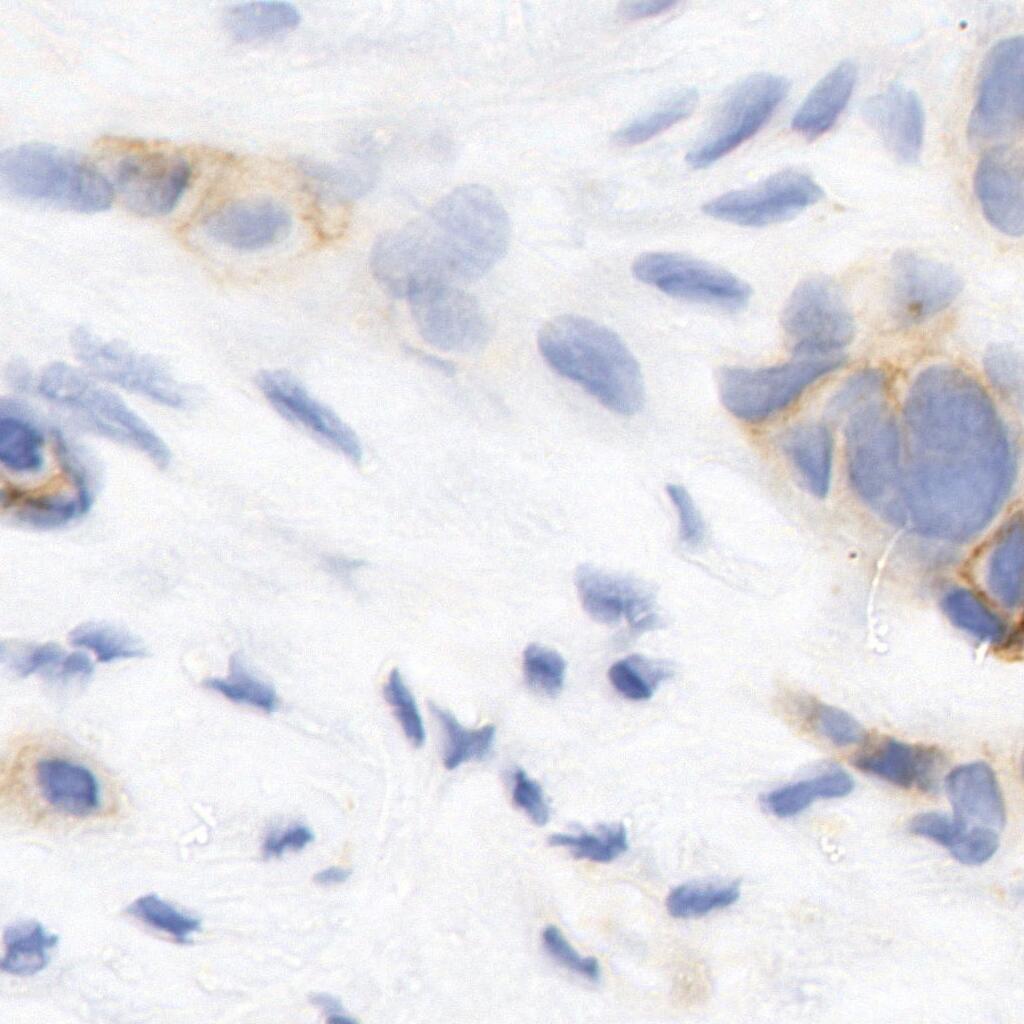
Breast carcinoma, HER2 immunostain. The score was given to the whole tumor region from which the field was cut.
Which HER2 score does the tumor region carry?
The region is negative for HER2 by immunohistochemistry (score 1+).